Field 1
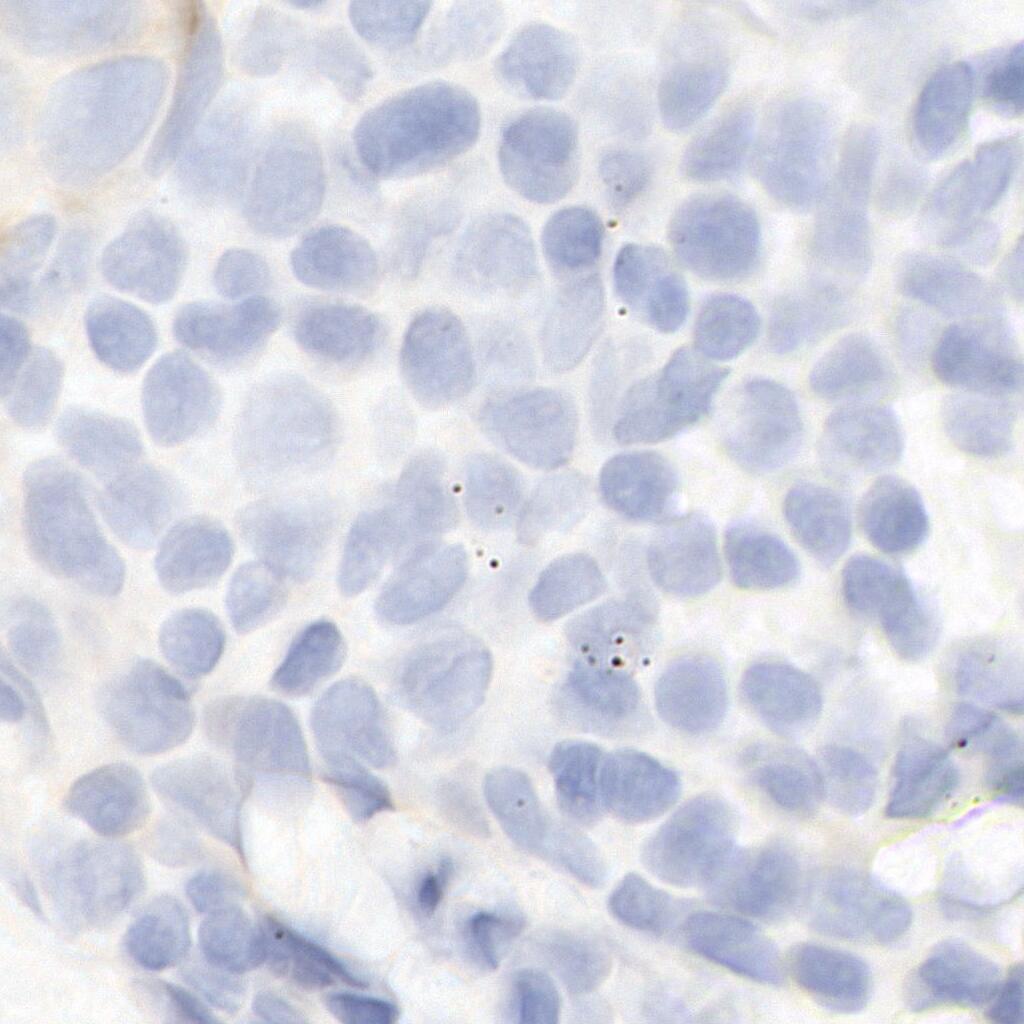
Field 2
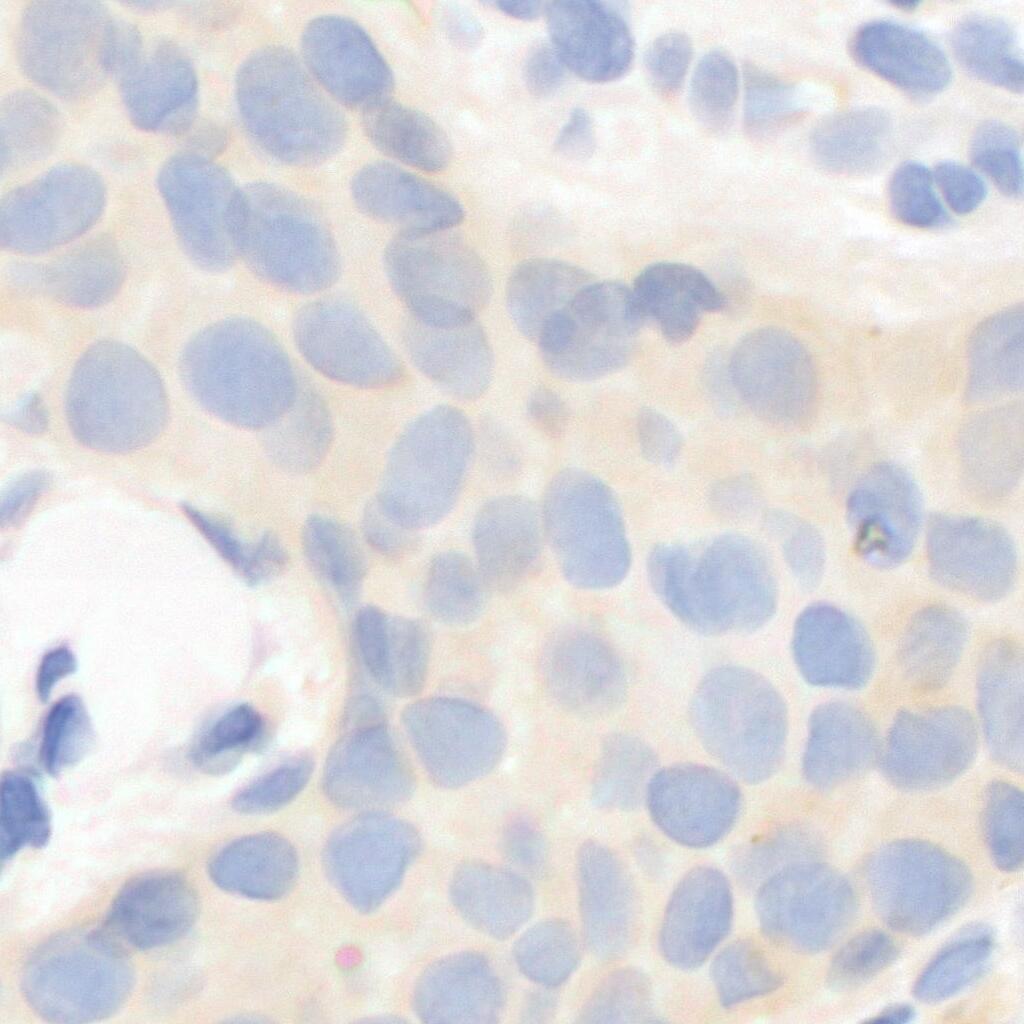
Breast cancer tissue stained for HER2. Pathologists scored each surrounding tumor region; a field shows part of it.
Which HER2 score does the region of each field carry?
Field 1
HER2 score of the region: 0, negative.
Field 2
HER2 score of the region: 0 (negative).